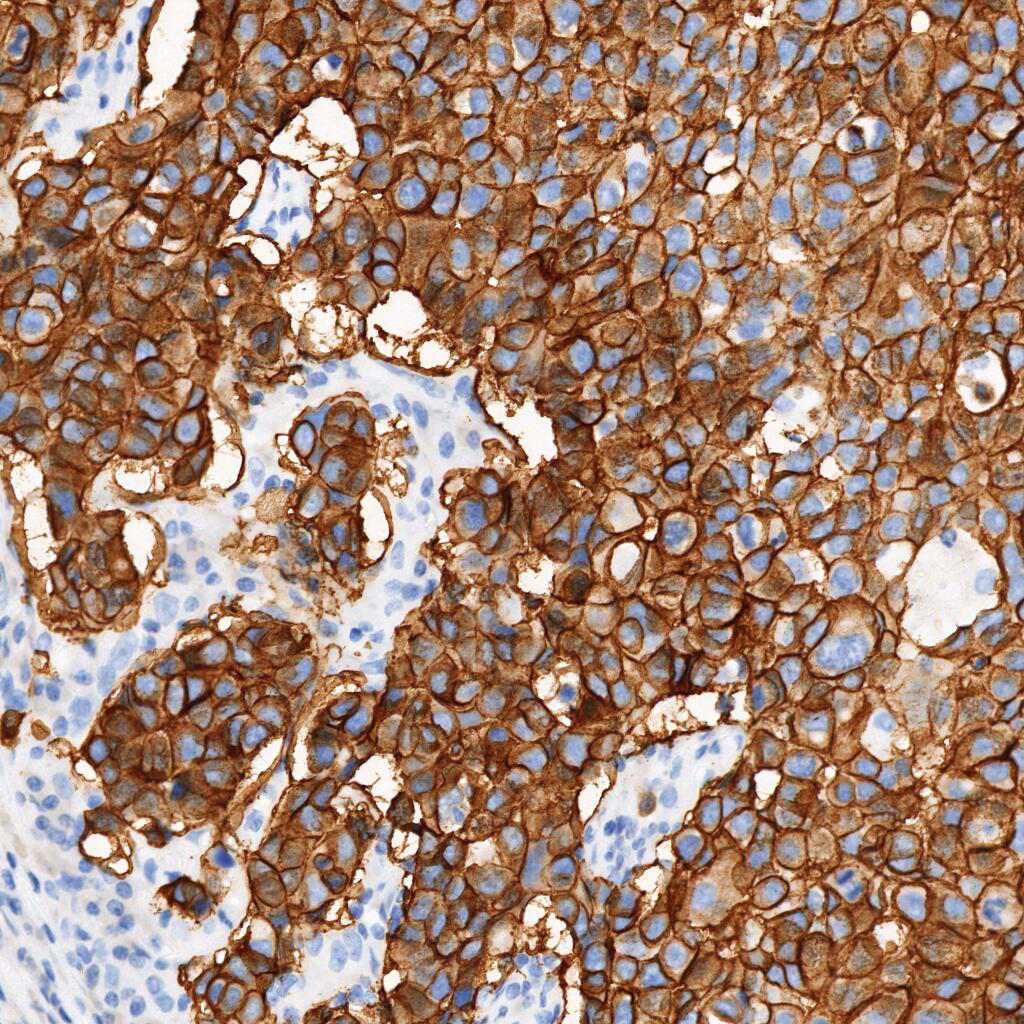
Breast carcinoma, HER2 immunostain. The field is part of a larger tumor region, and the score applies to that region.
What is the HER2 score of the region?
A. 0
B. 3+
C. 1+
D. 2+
B. 3+